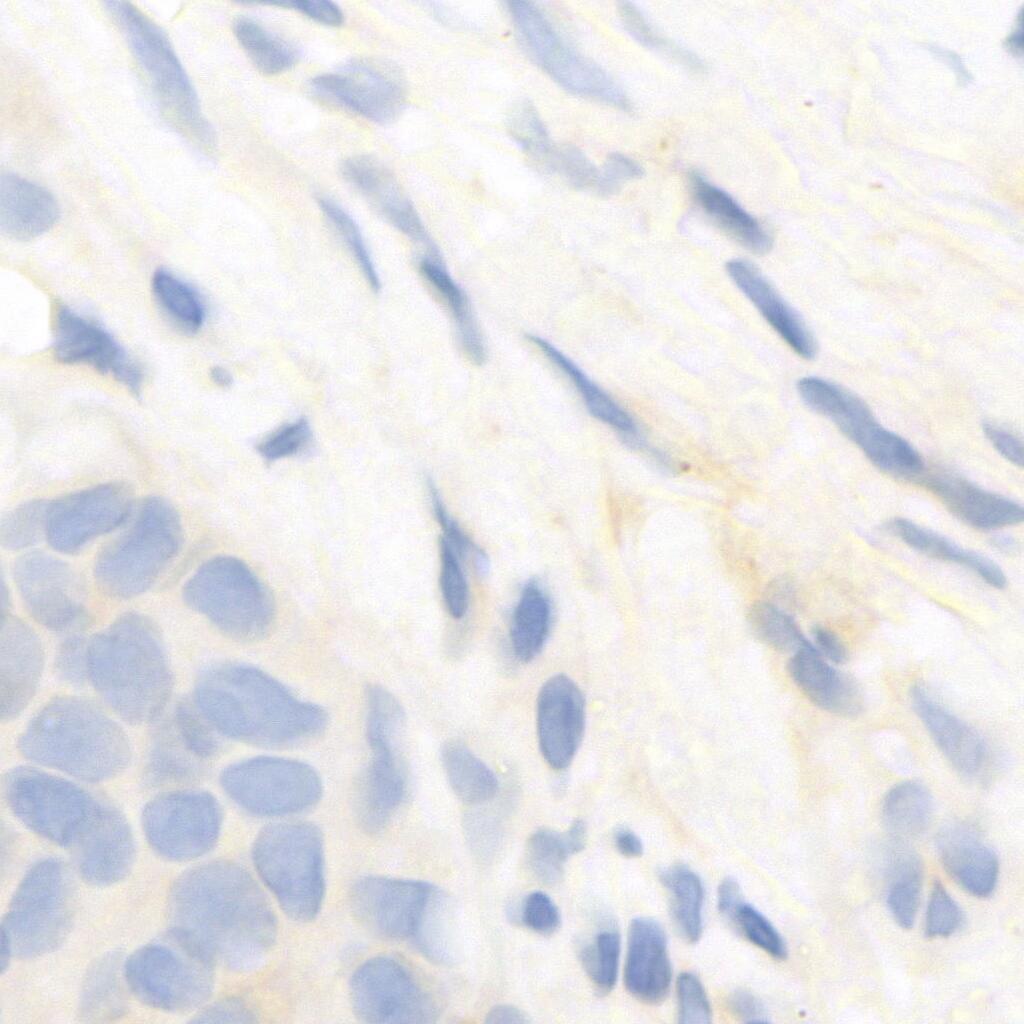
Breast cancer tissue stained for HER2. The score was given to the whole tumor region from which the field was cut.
Region's HER2 IHC score: 0
Interpretation: negative